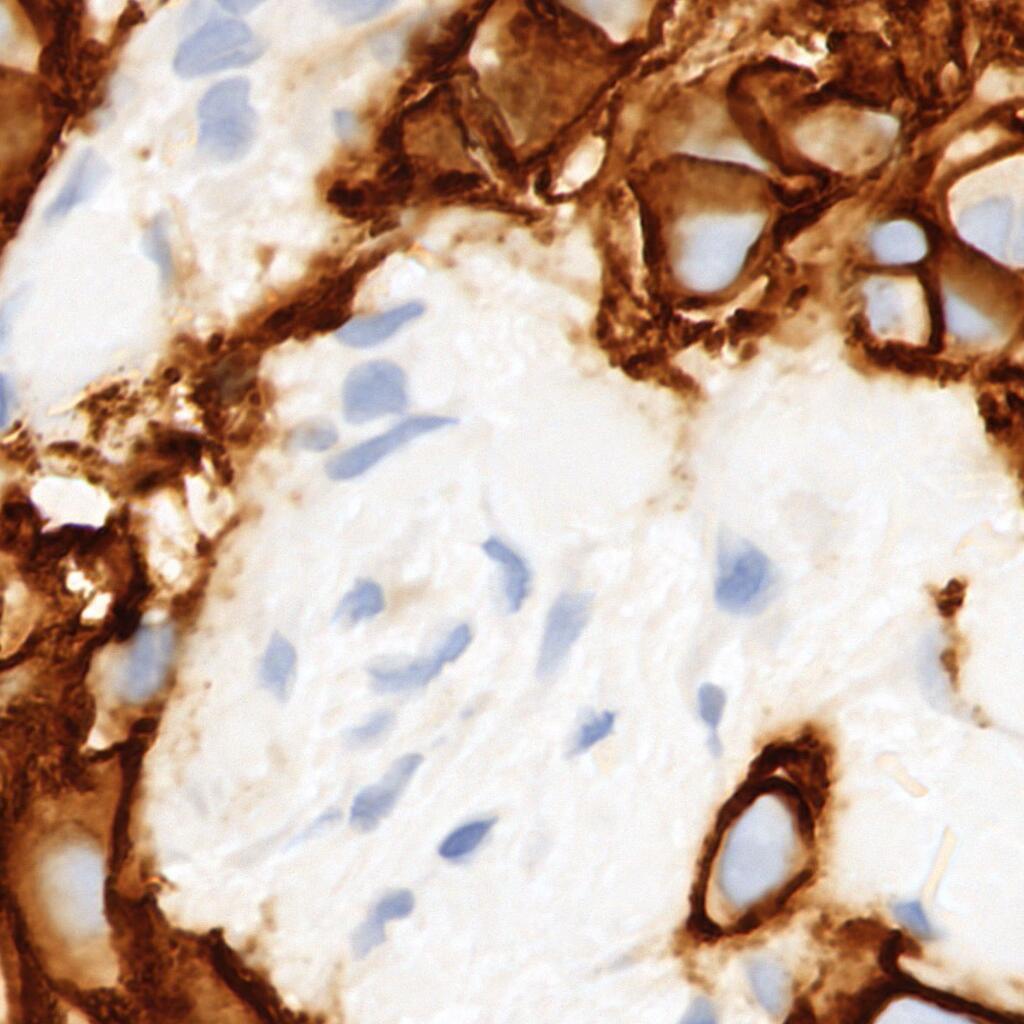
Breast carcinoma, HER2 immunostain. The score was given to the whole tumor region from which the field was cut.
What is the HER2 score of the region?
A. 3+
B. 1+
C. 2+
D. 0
A. 3+